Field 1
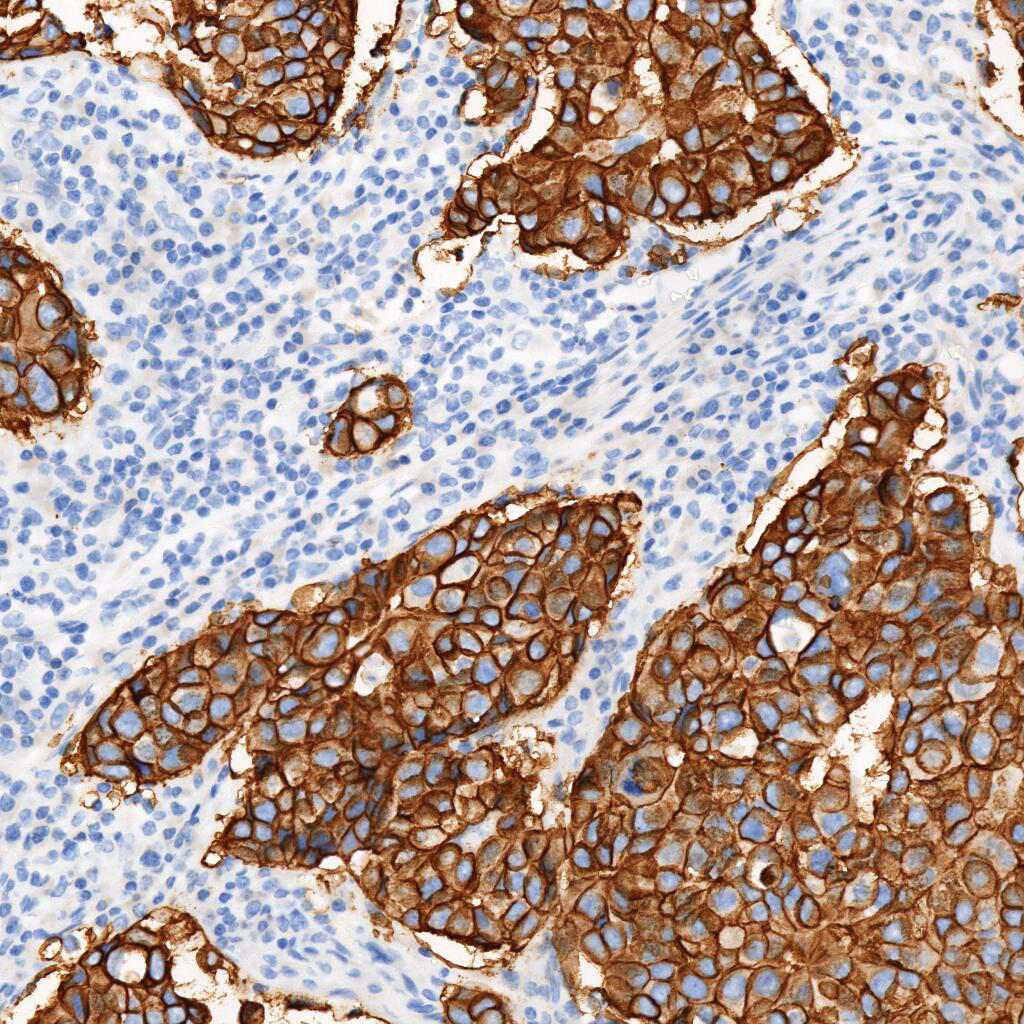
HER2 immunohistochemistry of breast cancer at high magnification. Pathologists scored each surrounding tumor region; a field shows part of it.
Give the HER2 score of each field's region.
HER2 score of the region: 3+ (positive).
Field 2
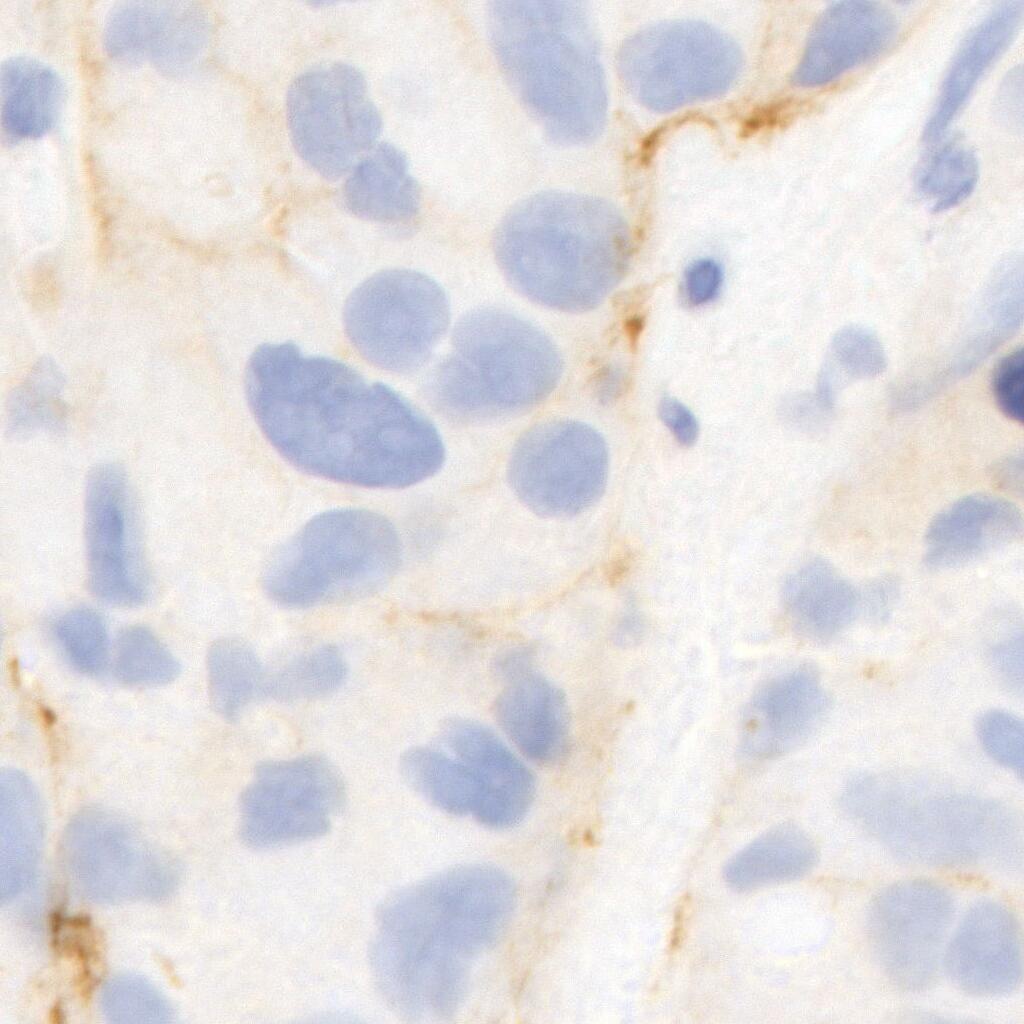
HER2 score of the region: 1+, negative.